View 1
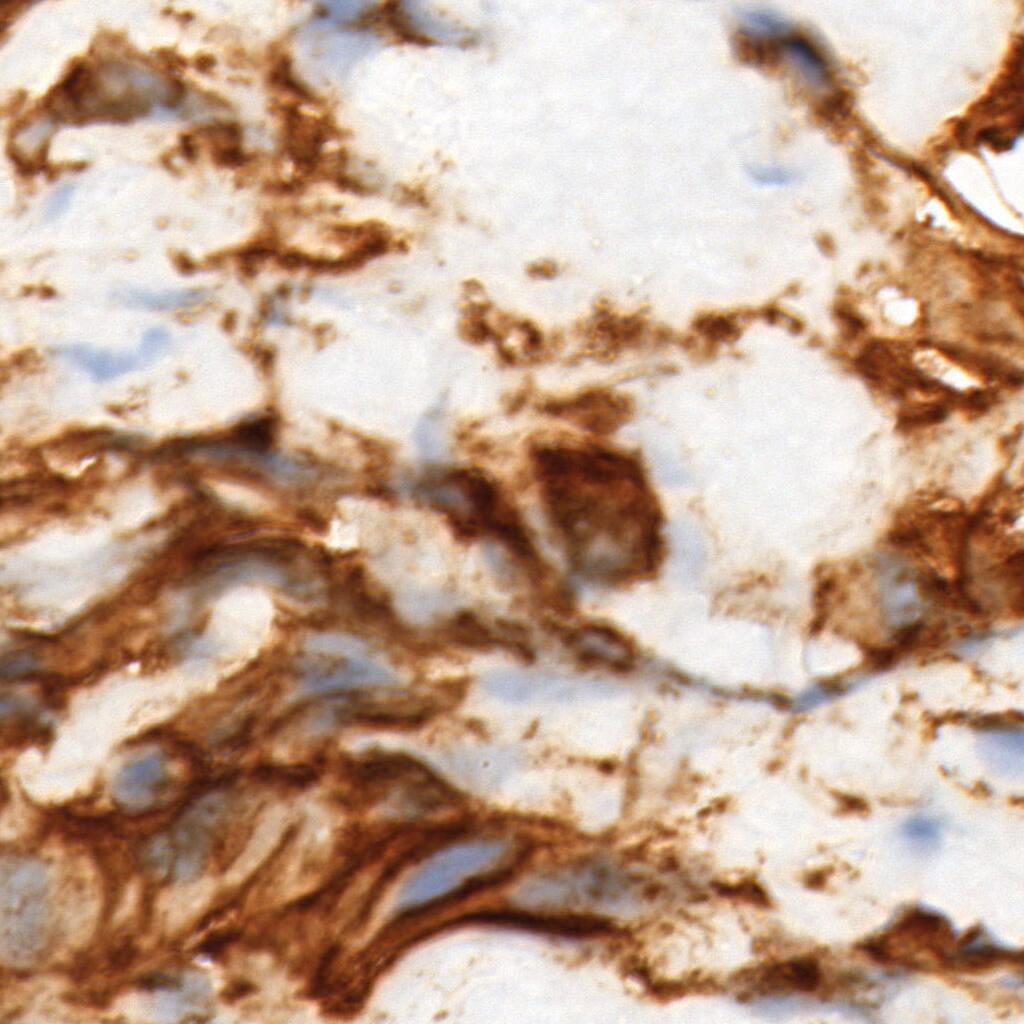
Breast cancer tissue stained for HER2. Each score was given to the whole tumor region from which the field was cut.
IHC score of the tumor region: 3+ (positive).
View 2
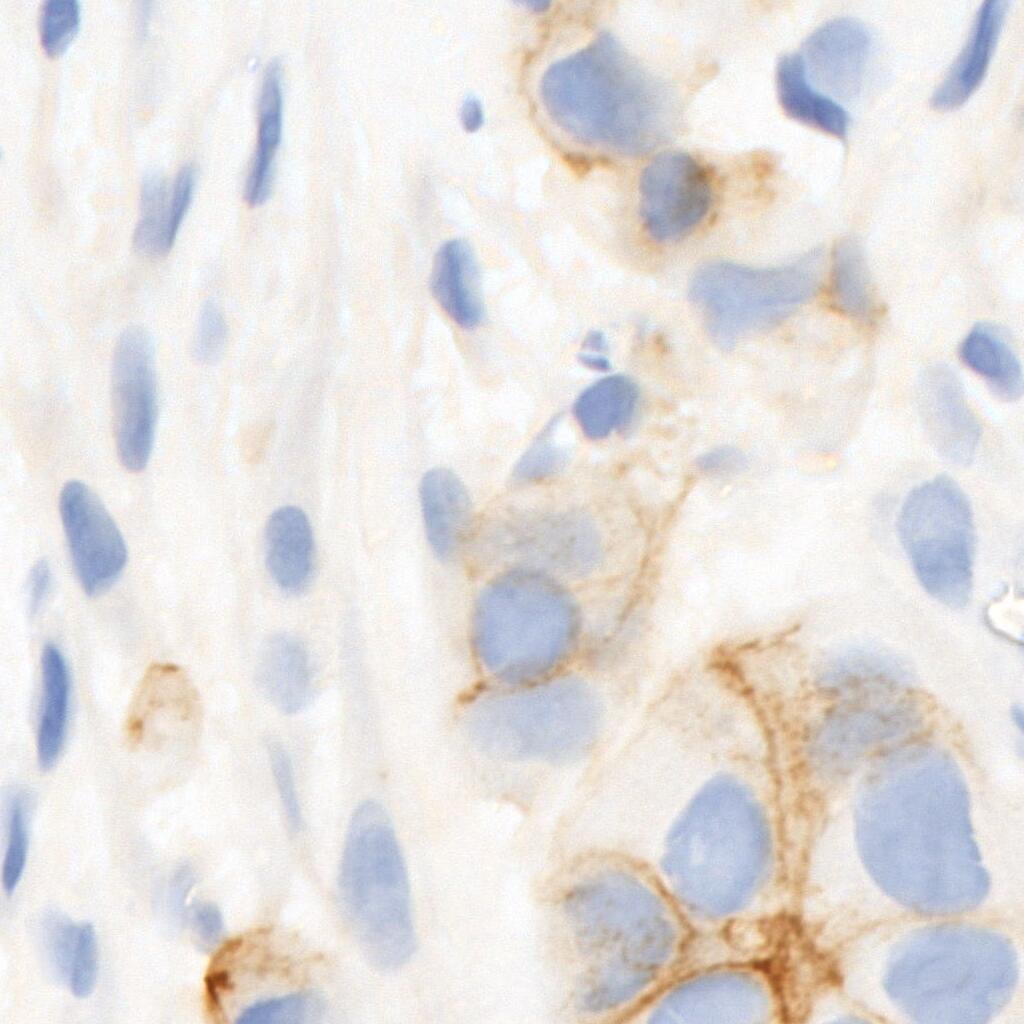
IHC score of the tumor region: 1+ (negative).
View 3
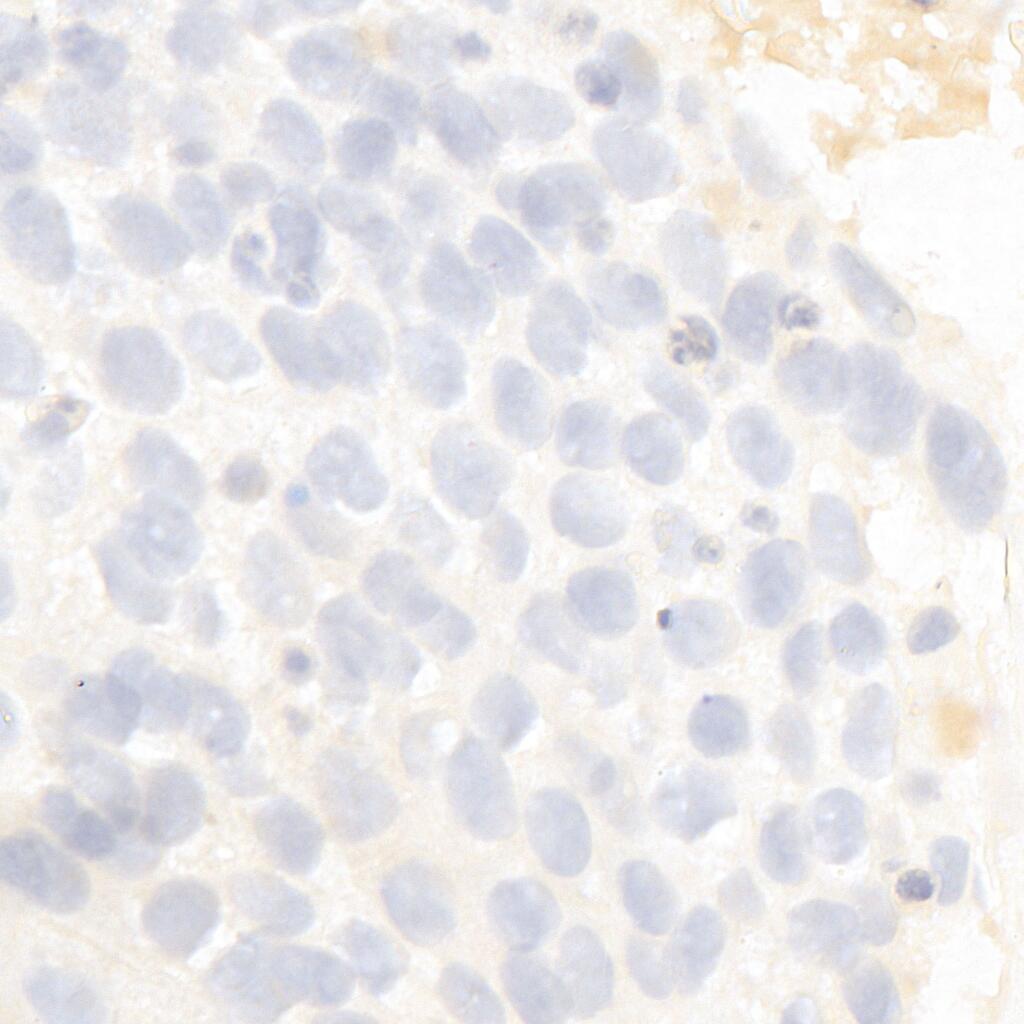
IHC score of the tumor region: 0 (negative).
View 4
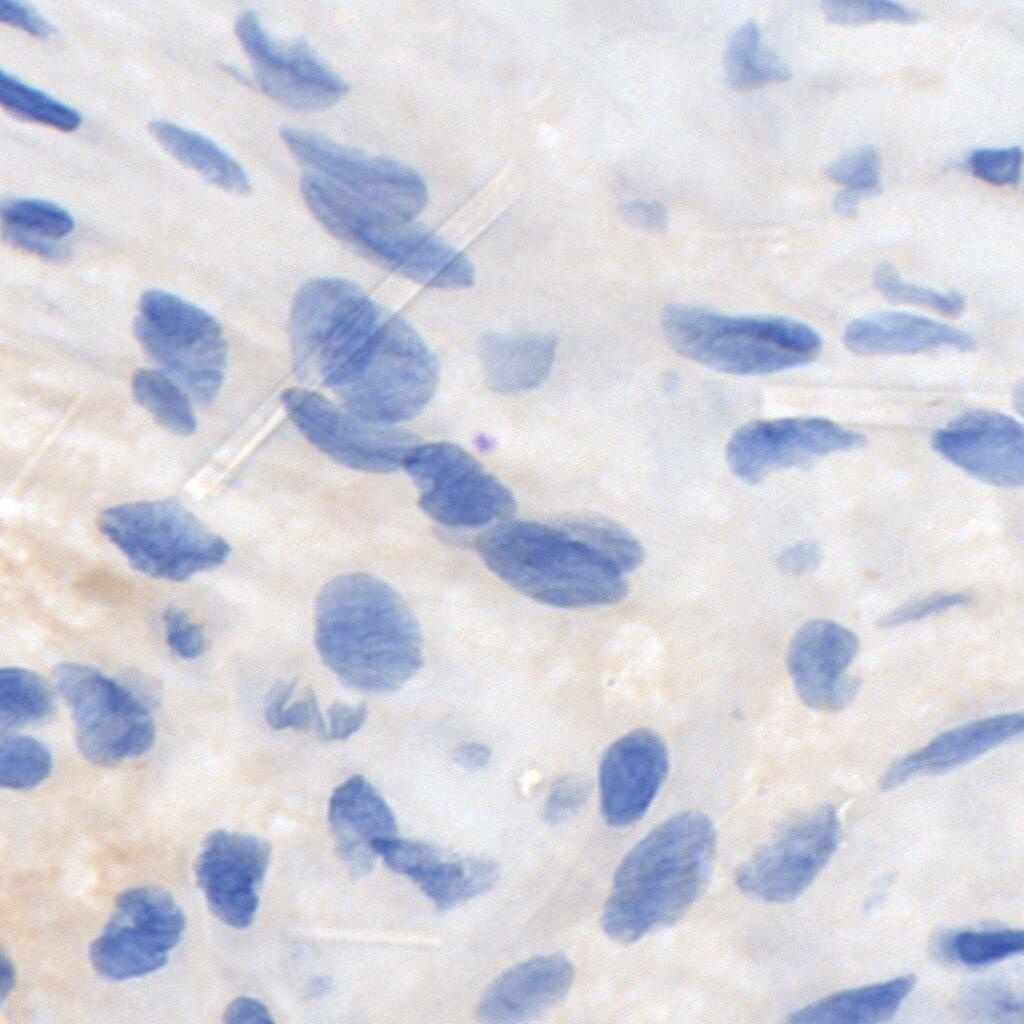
The region scores 0, which is negative.